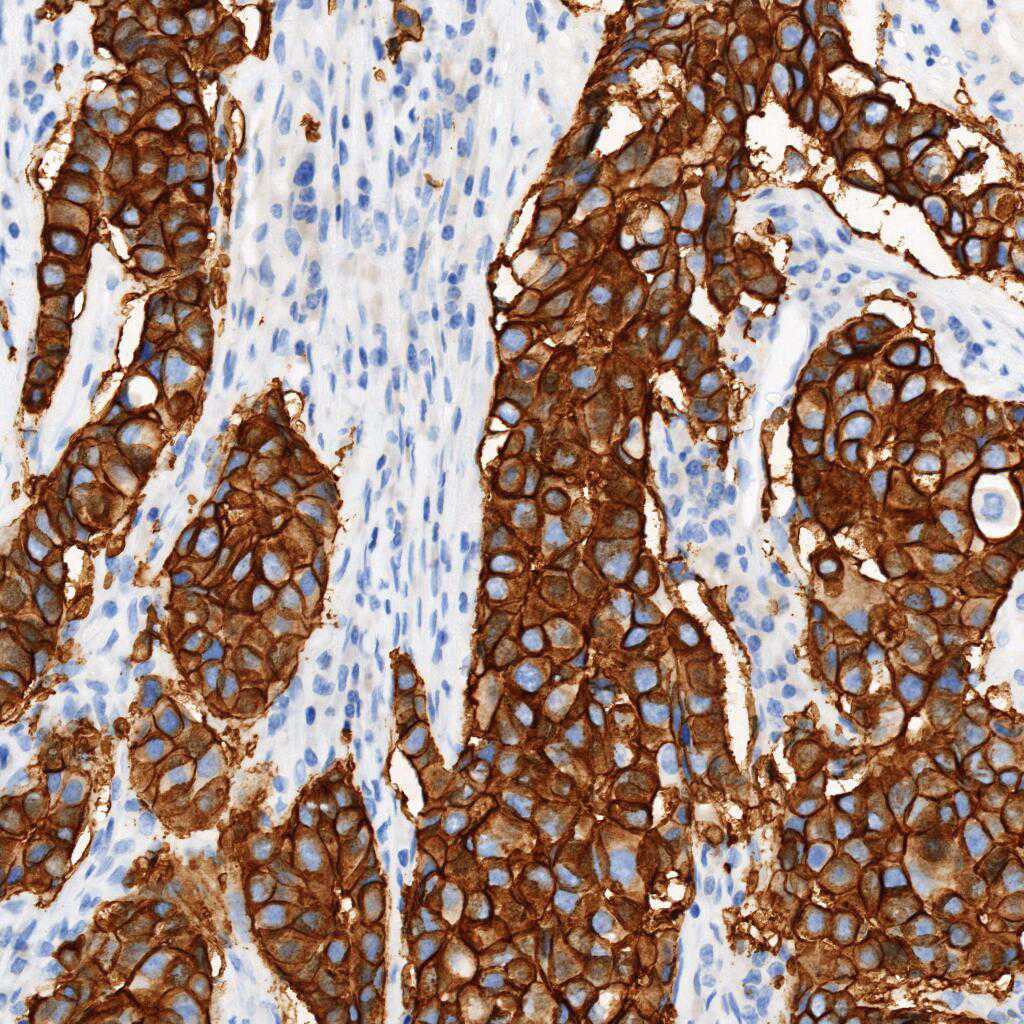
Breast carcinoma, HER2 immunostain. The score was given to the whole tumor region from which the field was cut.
The region scores 3+, which is positive.